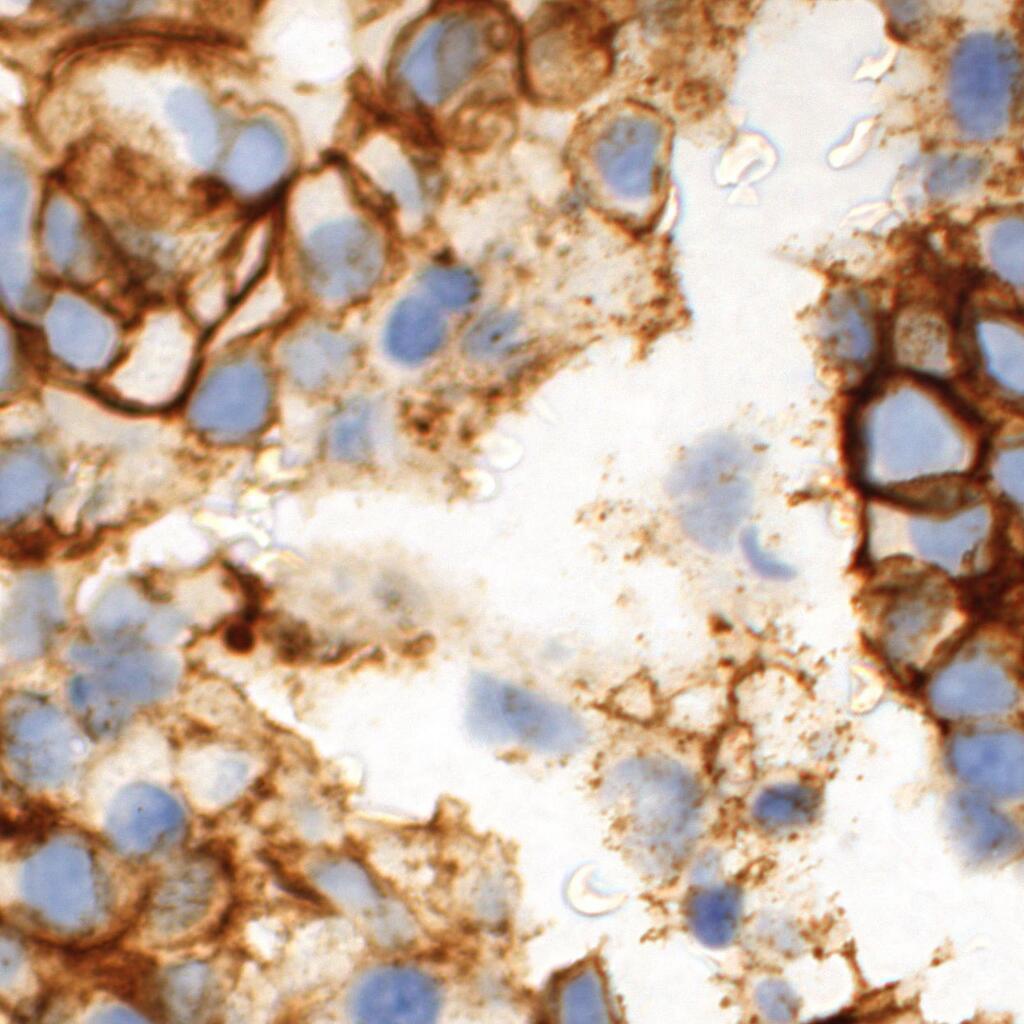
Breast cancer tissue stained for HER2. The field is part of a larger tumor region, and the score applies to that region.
Region's HER2 IHC score: 3+
Interpretation: positive